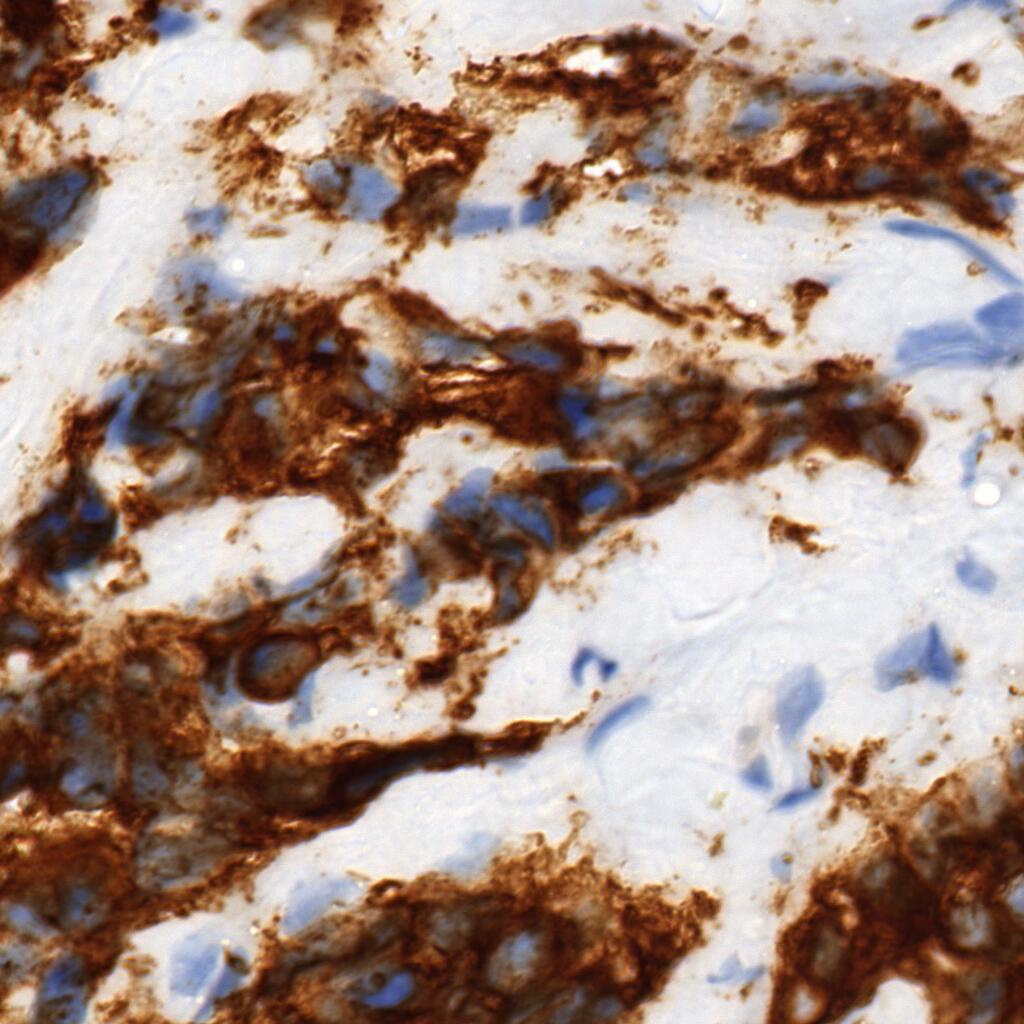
HER2 IHC of a breast tumor.
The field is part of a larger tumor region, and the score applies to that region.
HER2 score of the region: 3+
Interpretation: positive